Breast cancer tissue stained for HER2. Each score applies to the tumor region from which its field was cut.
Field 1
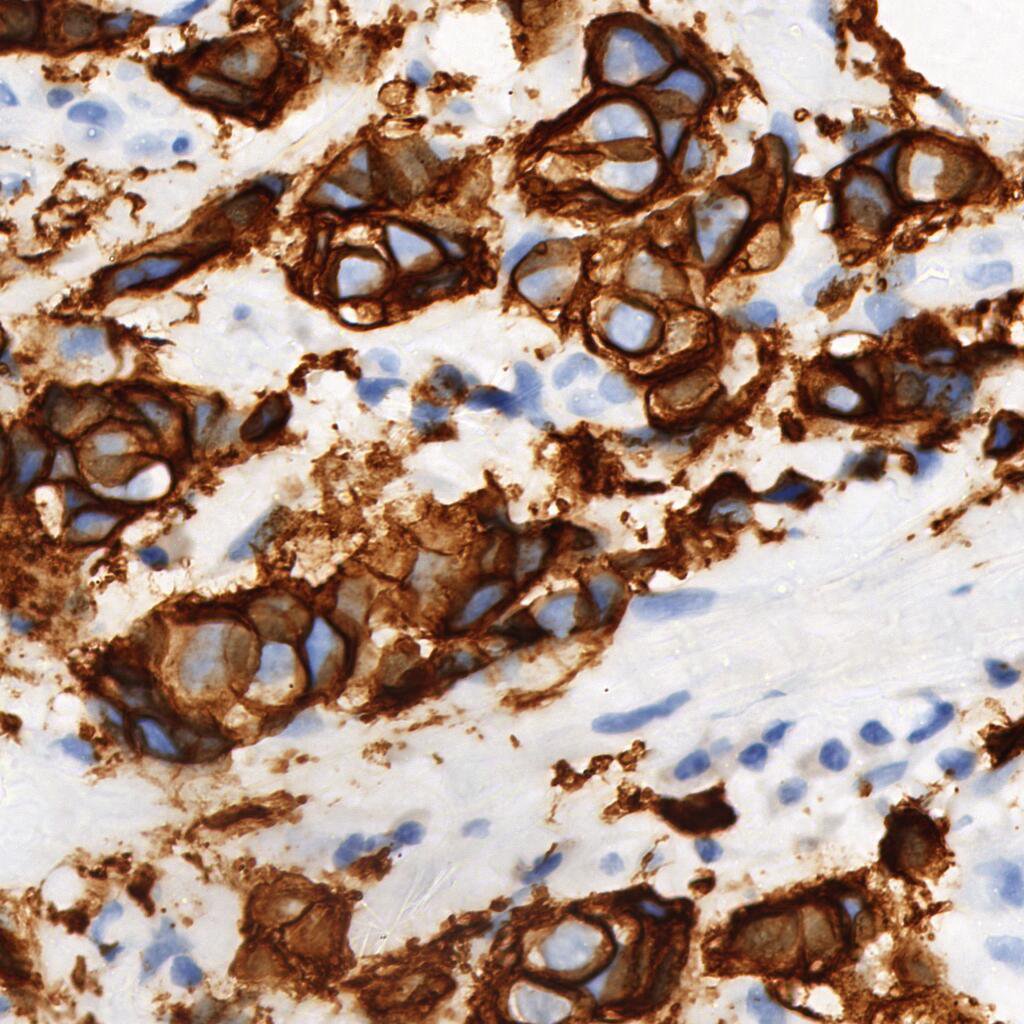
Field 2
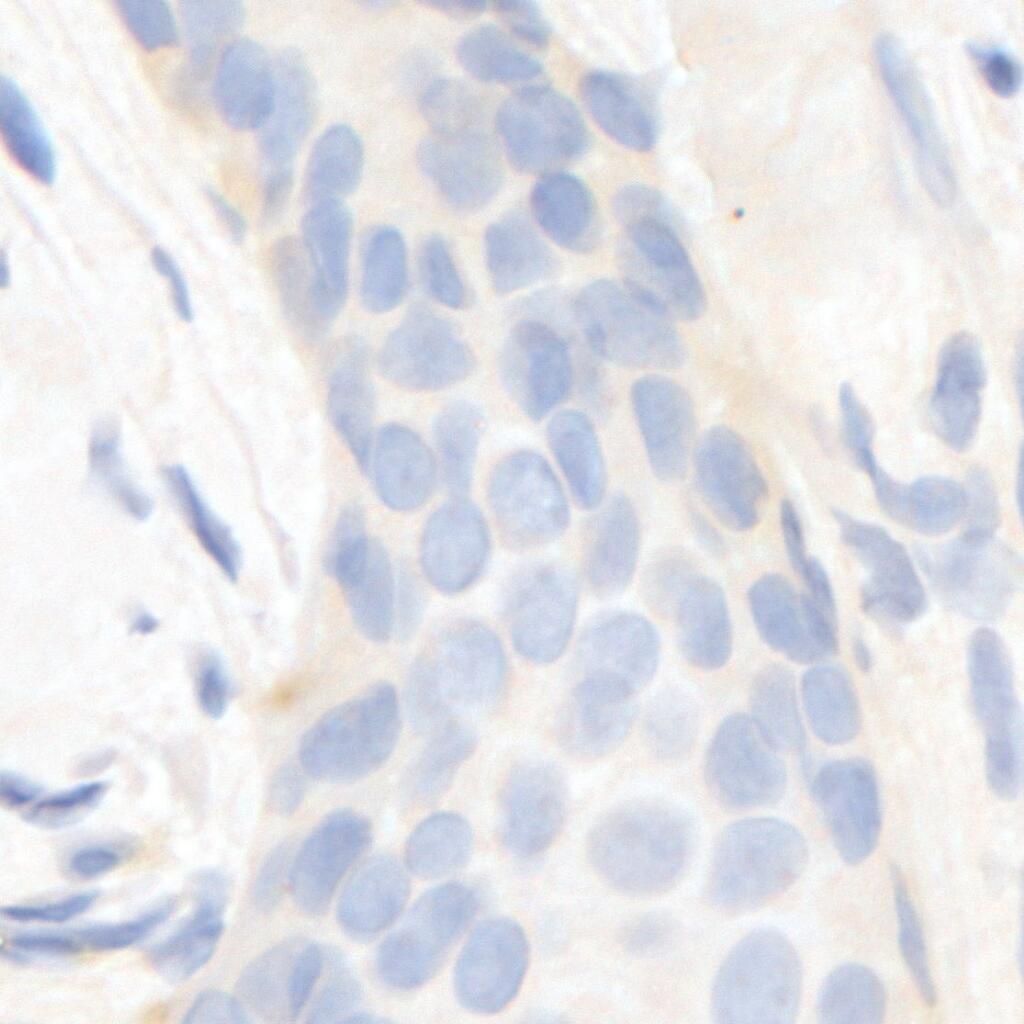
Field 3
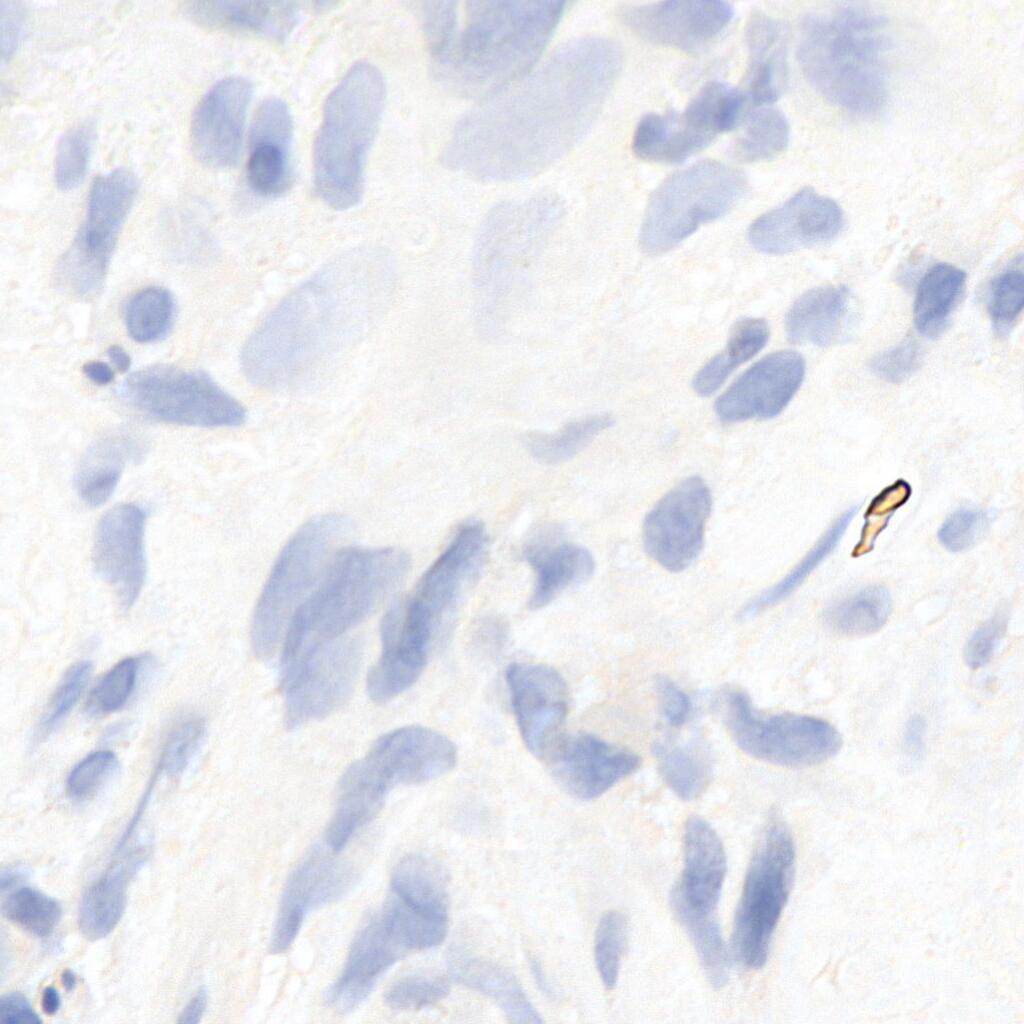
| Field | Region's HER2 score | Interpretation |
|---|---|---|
| 1 | 3+ | positive |
| 2 | 0 | negative |
| 3 | 0 | negative |